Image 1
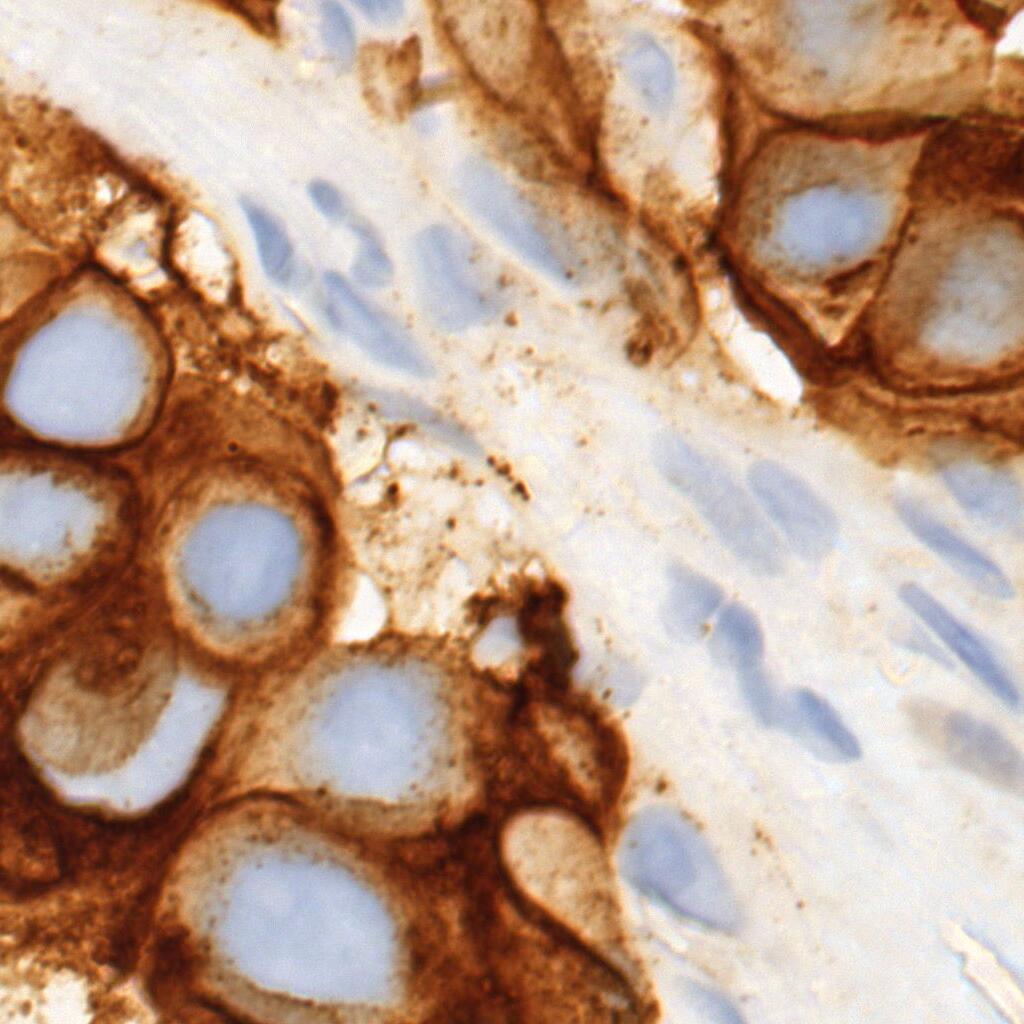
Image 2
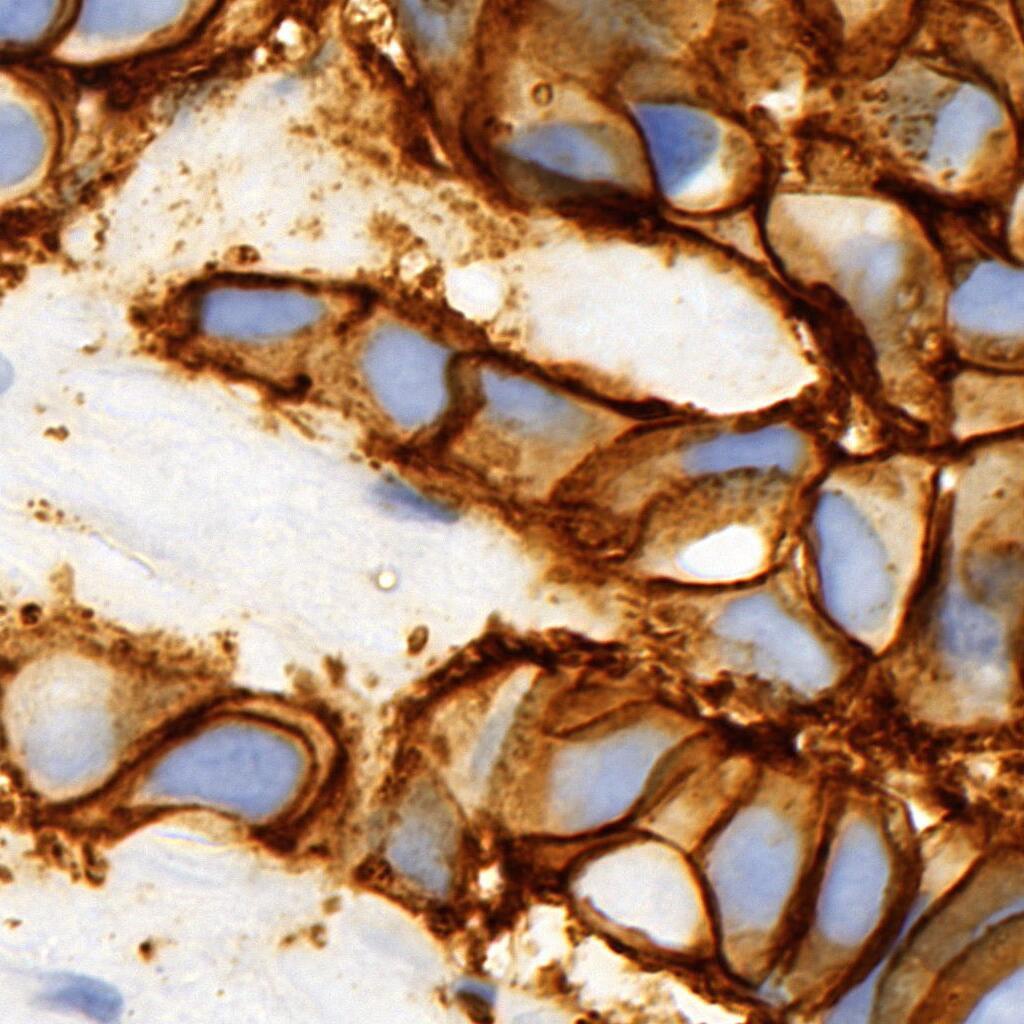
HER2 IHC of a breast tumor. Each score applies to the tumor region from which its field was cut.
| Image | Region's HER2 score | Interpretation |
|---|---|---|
| 1 | 3+ | positive |
| 2 | 3+ | positive |